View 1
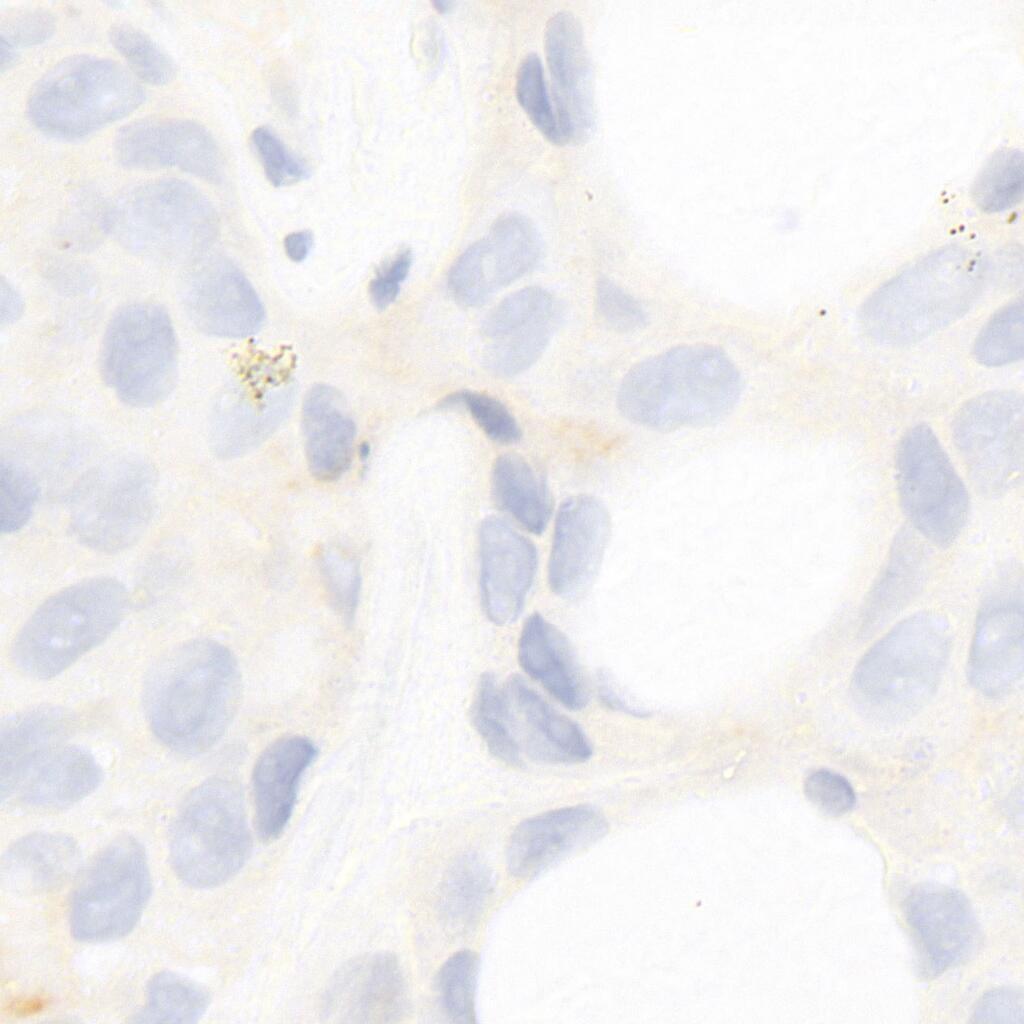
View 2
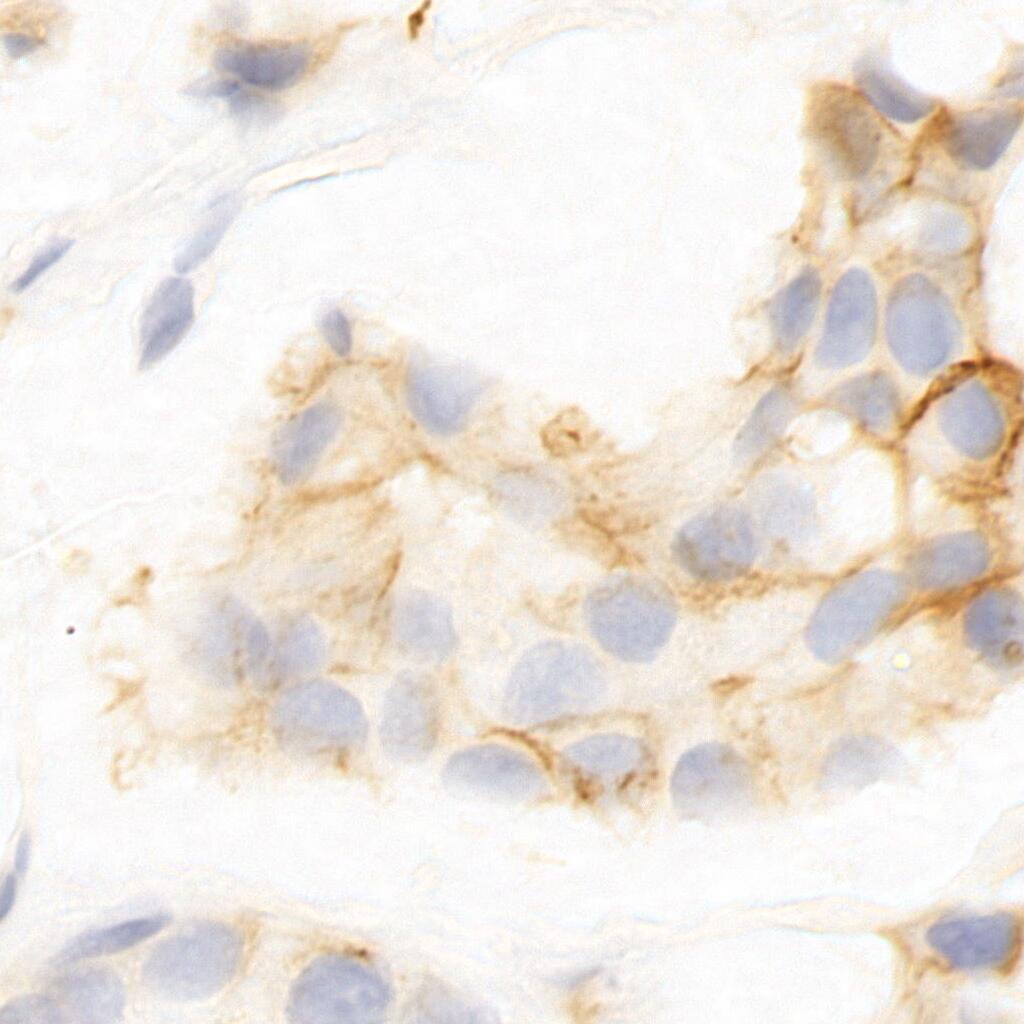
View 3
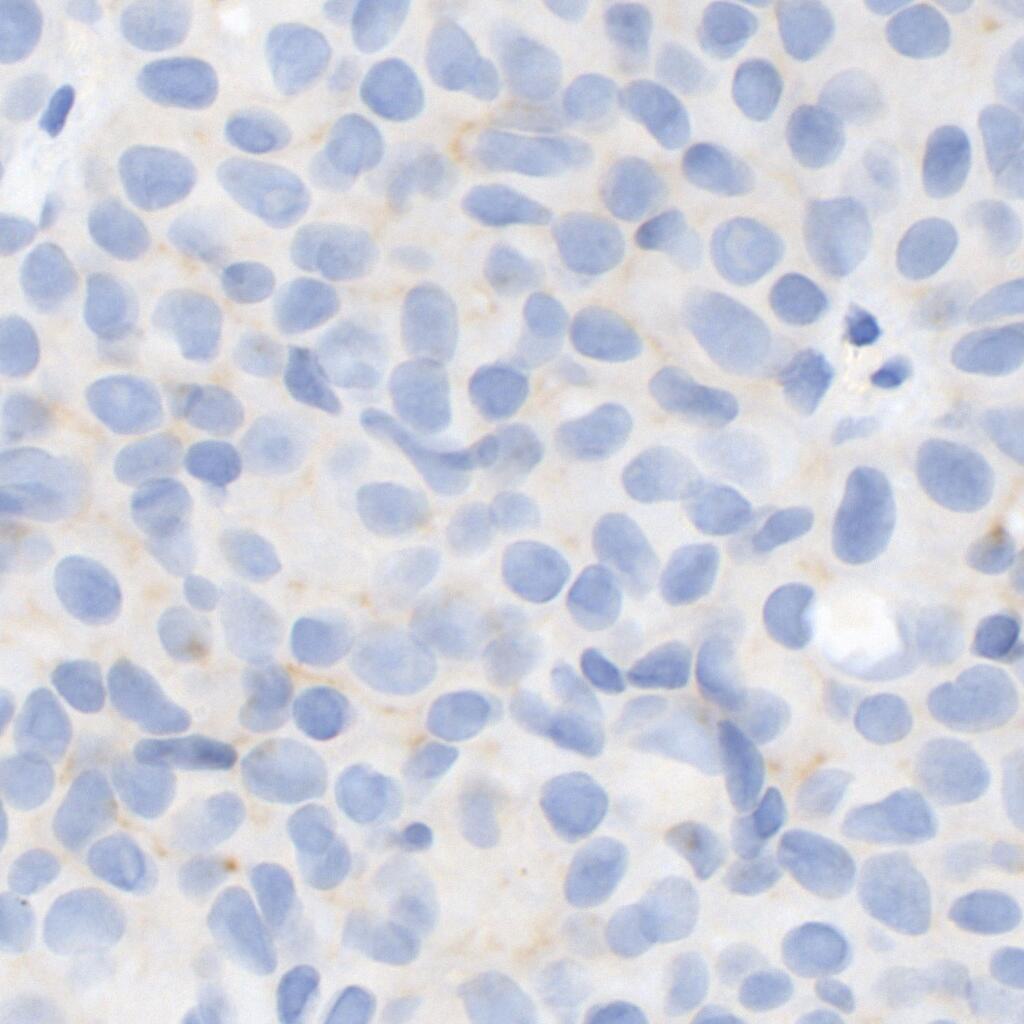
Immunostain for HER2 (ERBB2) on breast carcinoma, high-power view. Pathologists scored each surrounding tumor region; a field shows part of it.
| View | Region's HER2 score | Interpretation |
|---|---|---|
| 1 | 0 | negative |
| 2 | 1+ | negative |
| 3 | 0 | negative |